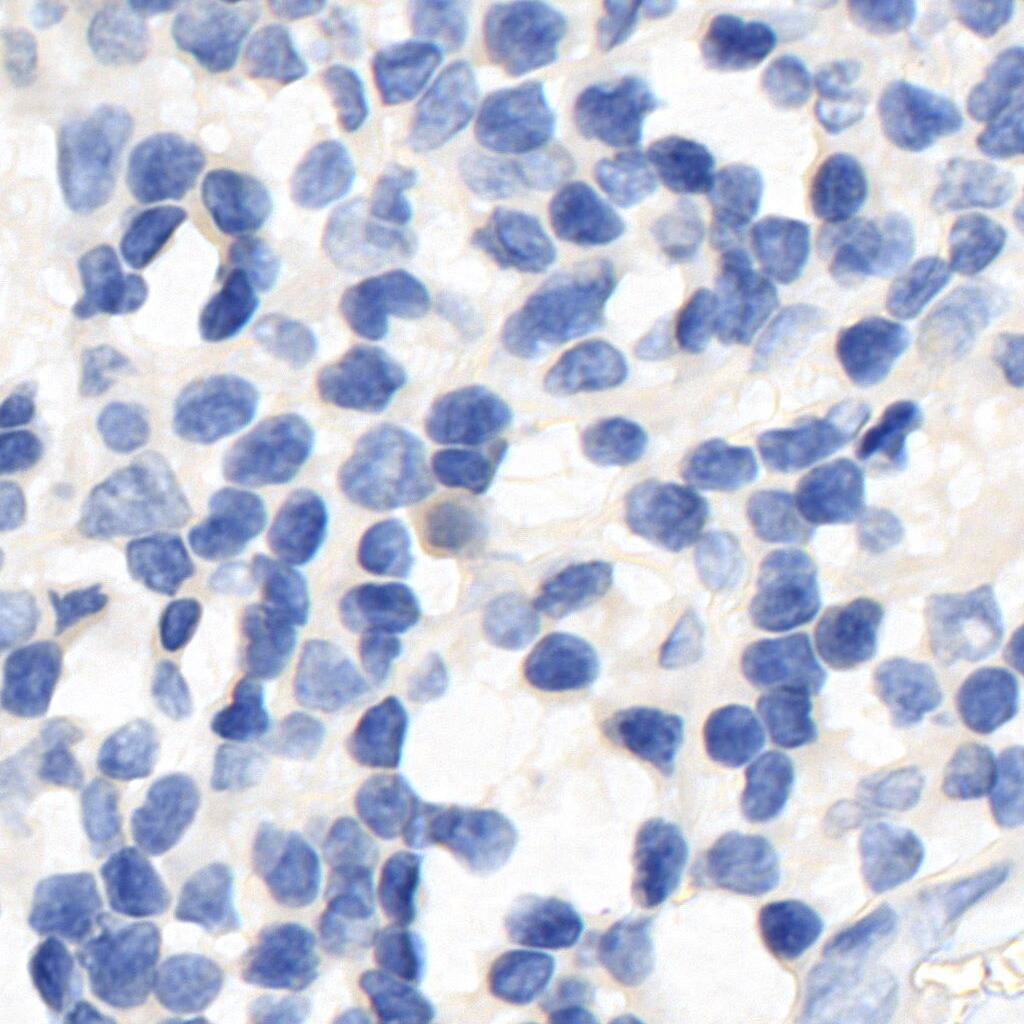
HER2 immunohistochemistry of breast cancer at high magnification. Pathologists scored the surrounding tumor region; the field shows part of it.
HER2 score of the region: 0
Interpretation: negative